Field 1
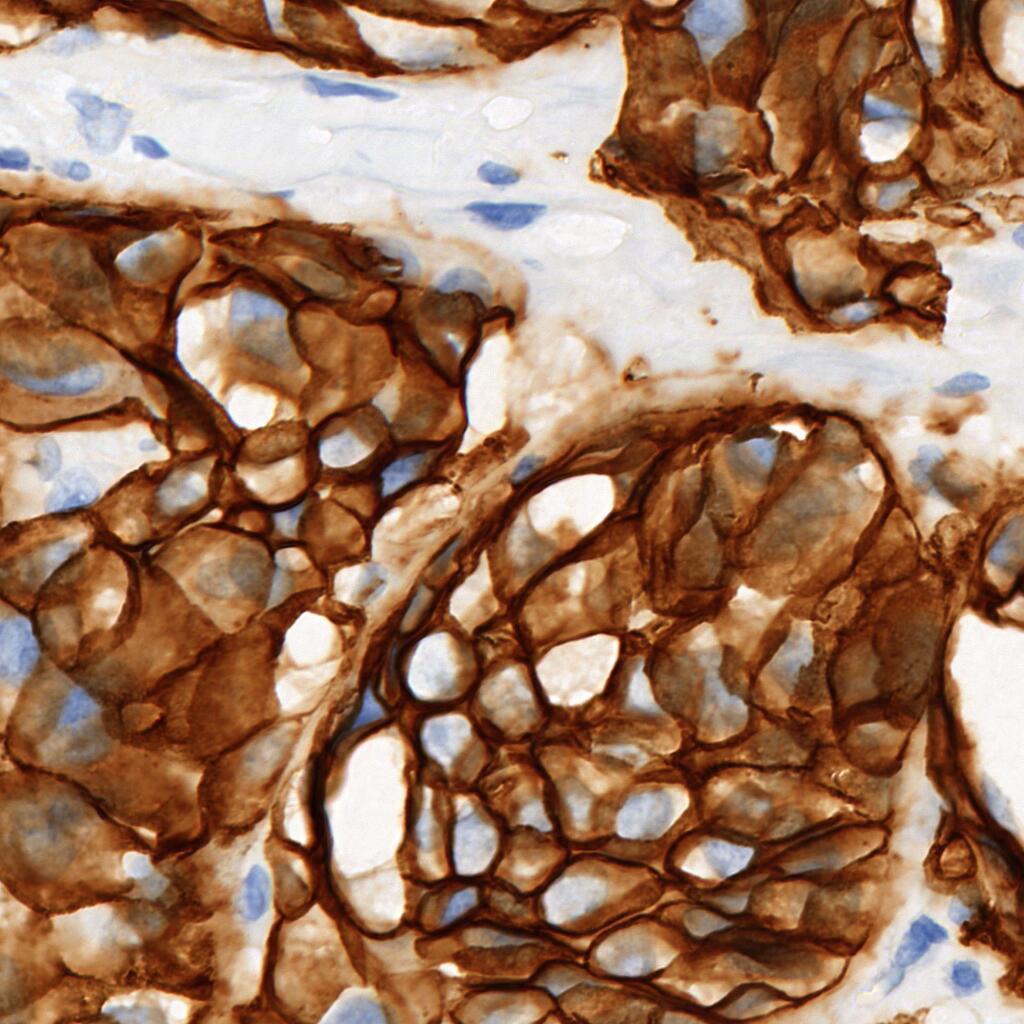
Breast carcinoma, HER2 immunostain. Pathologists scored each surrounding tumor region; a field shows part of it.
The region scores 3+, a score defined as intense, complete circumferential membrane staining in over 10% of tumor cells. The result is positive.
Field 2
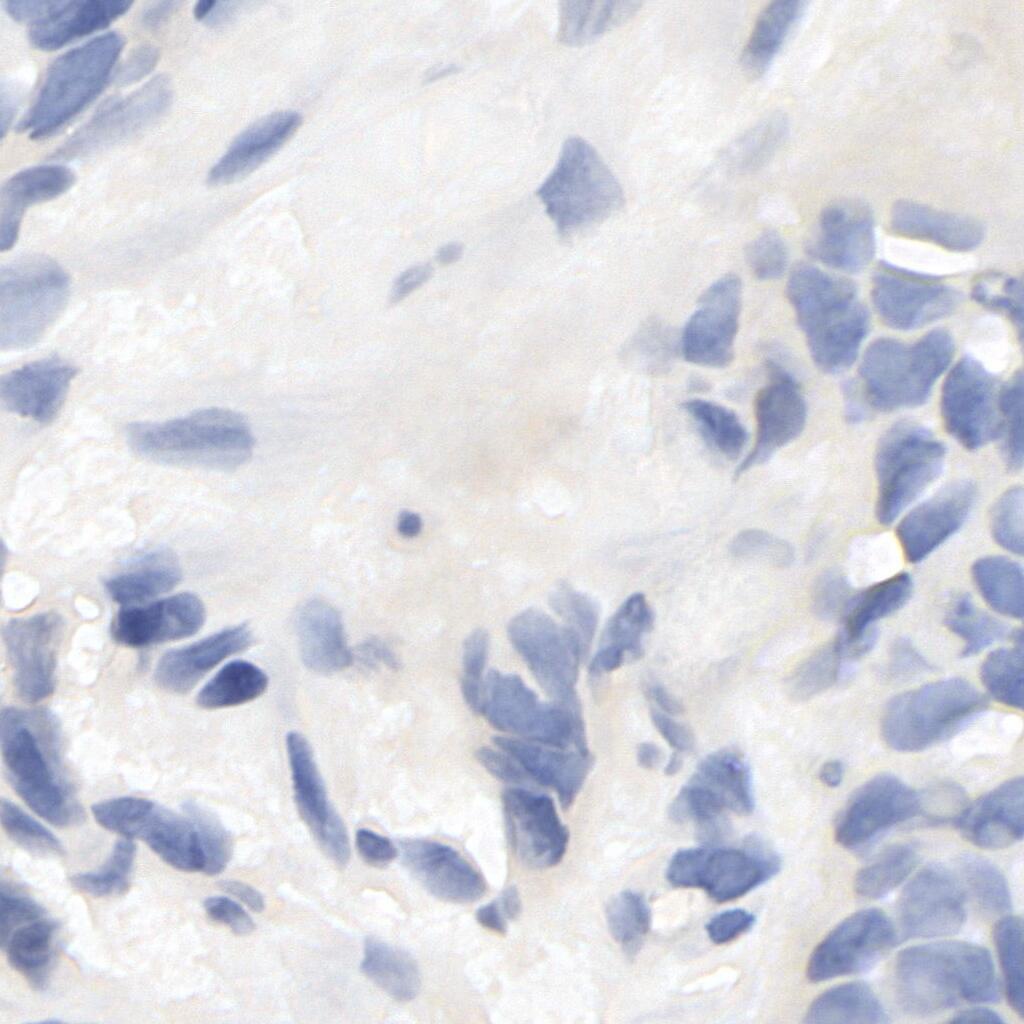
IHC score of the tumor region: 0, negative.
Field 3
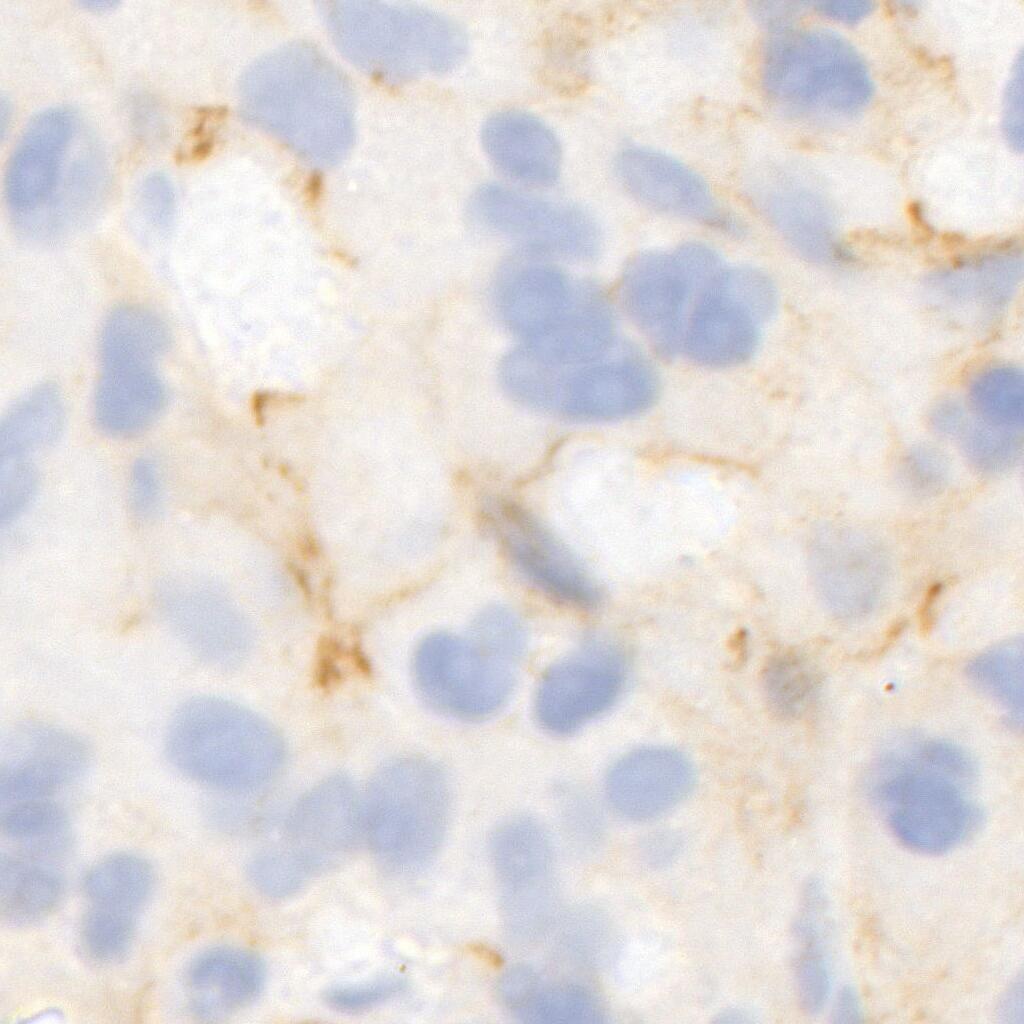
The region is negative for HER2 by immunohistochemistry (score 1+).
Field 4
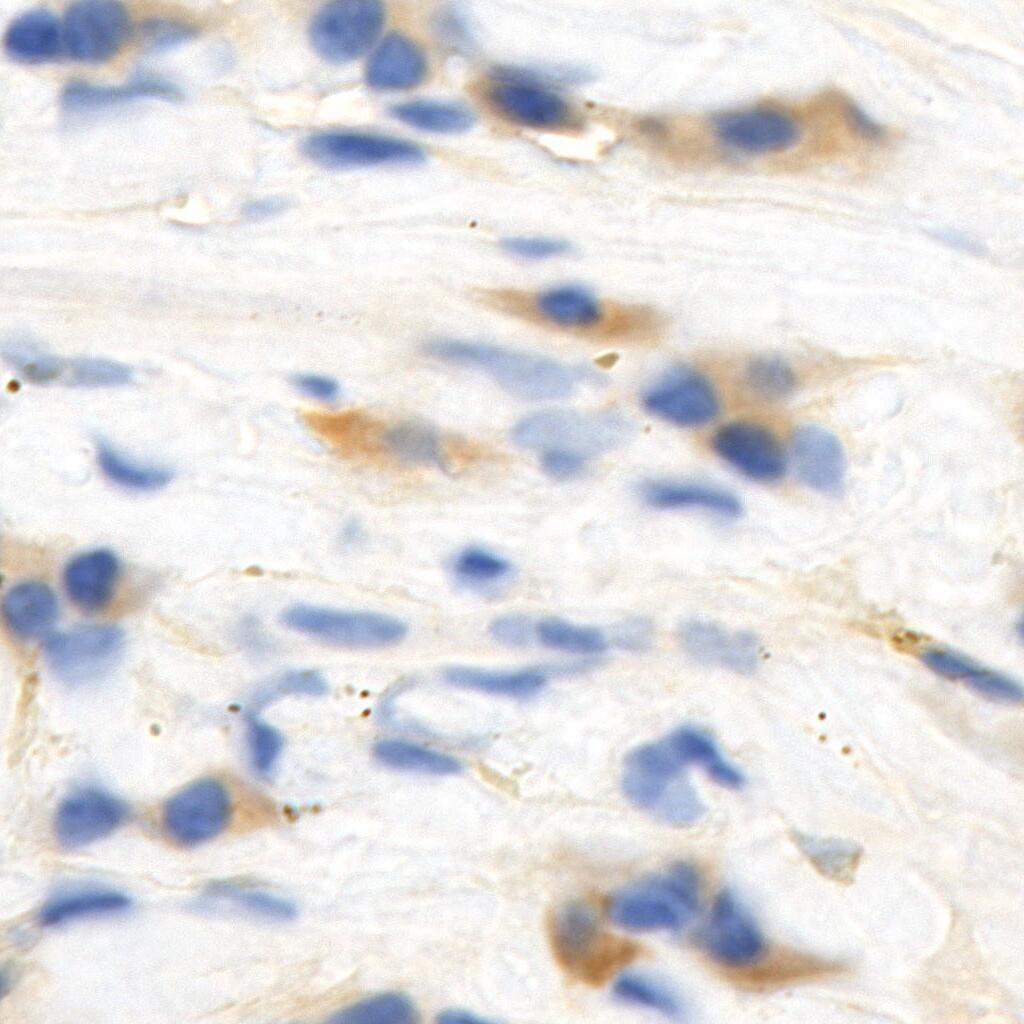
The region scores 0, which is negative.